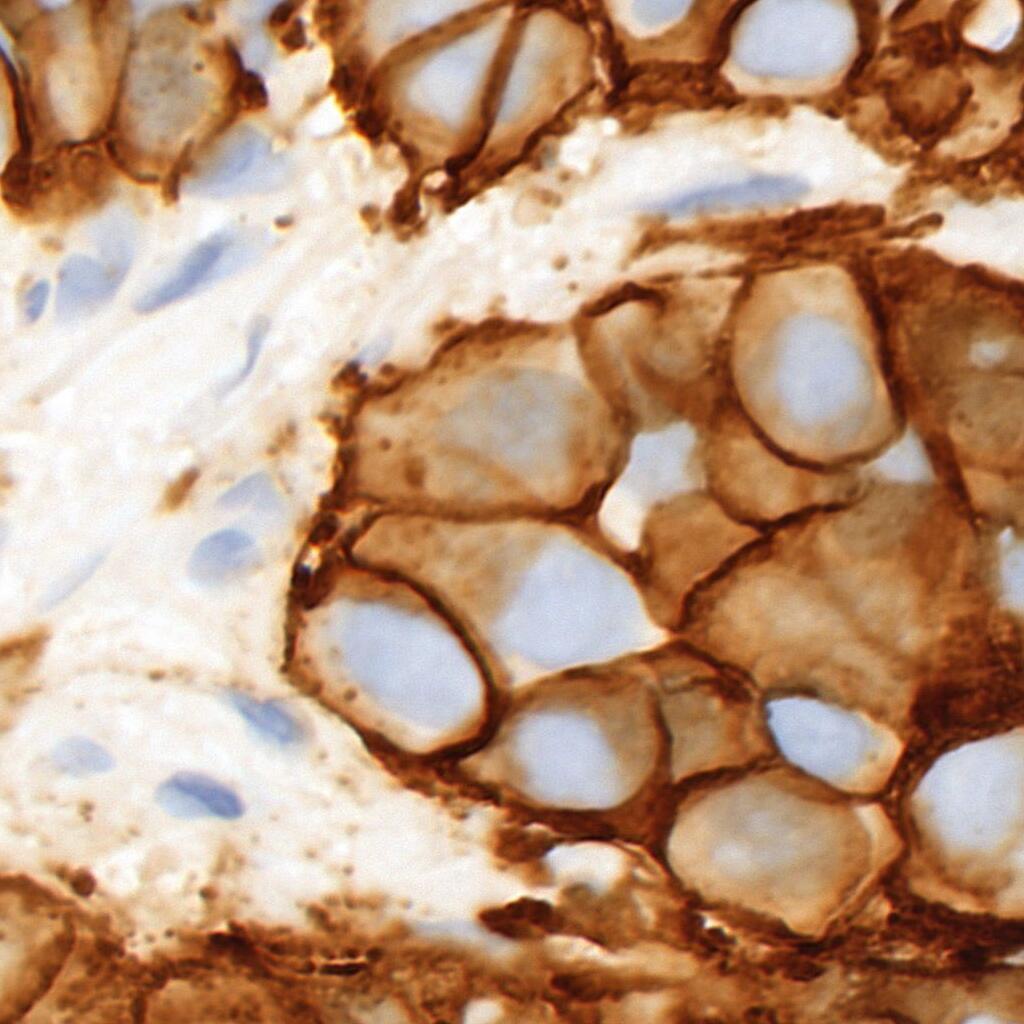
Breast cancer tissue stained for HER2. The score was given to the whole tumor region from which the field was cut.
IHC score of the tumor region: 3+
Interpretation: positive